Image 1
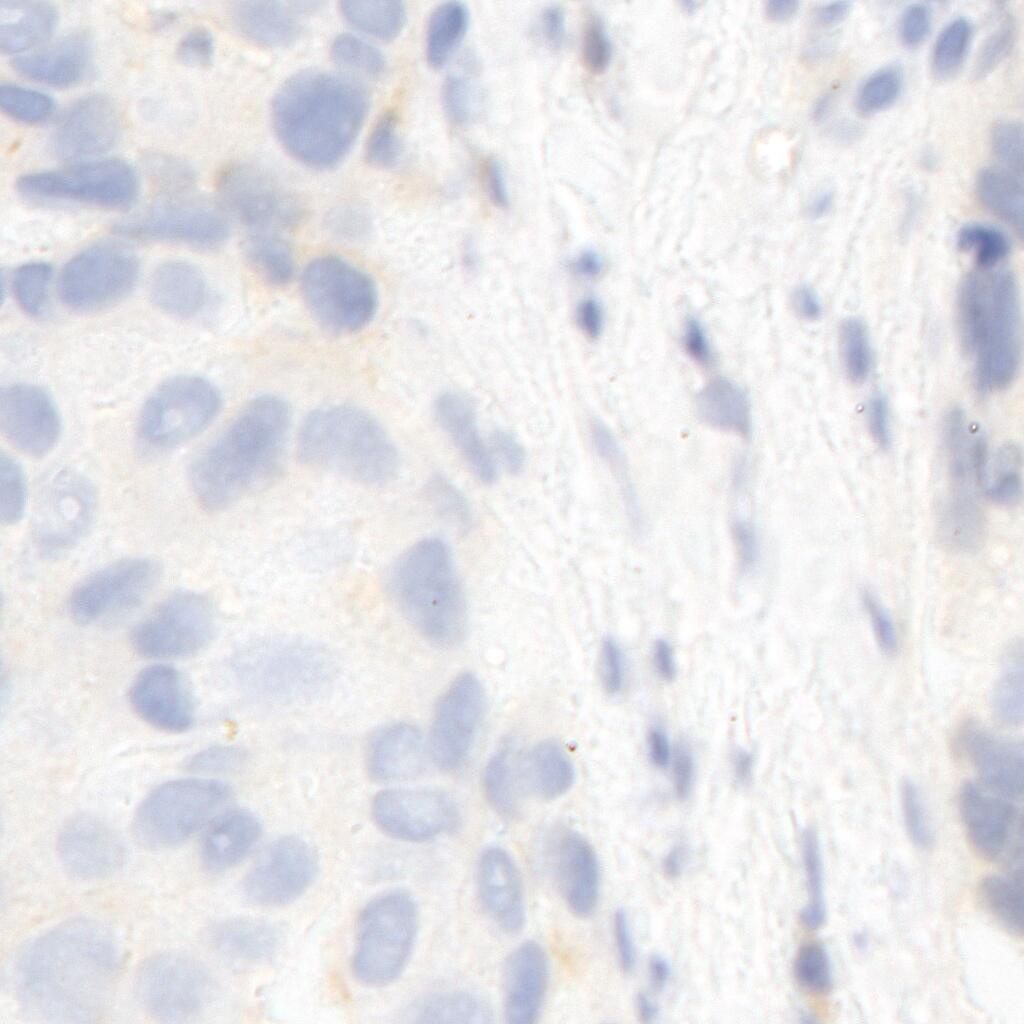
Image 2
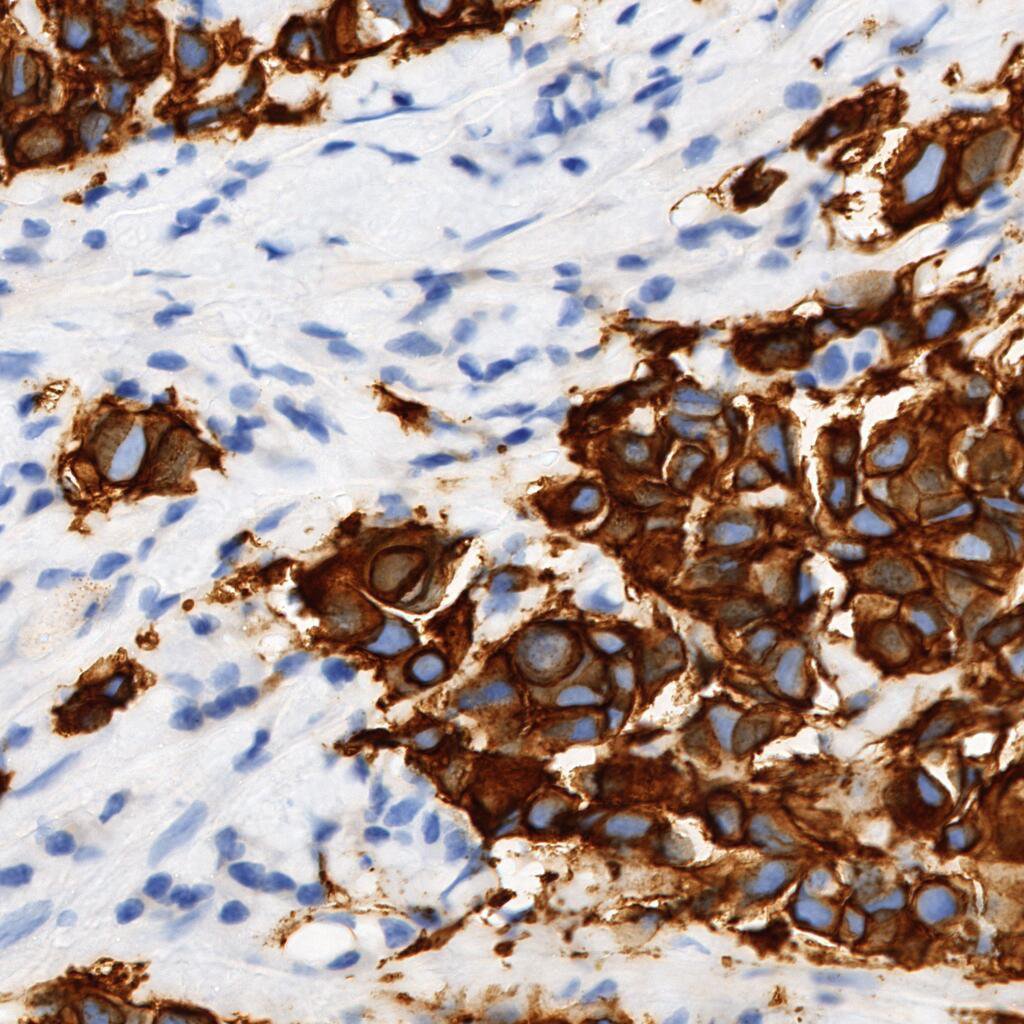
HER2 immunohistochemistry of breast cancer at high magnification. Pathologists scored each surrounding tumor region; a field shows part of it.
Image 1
The region is negative for HER2 by immunohistochemistry (score 0).
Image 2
Region's HER2 IHC score: 3+, positive.